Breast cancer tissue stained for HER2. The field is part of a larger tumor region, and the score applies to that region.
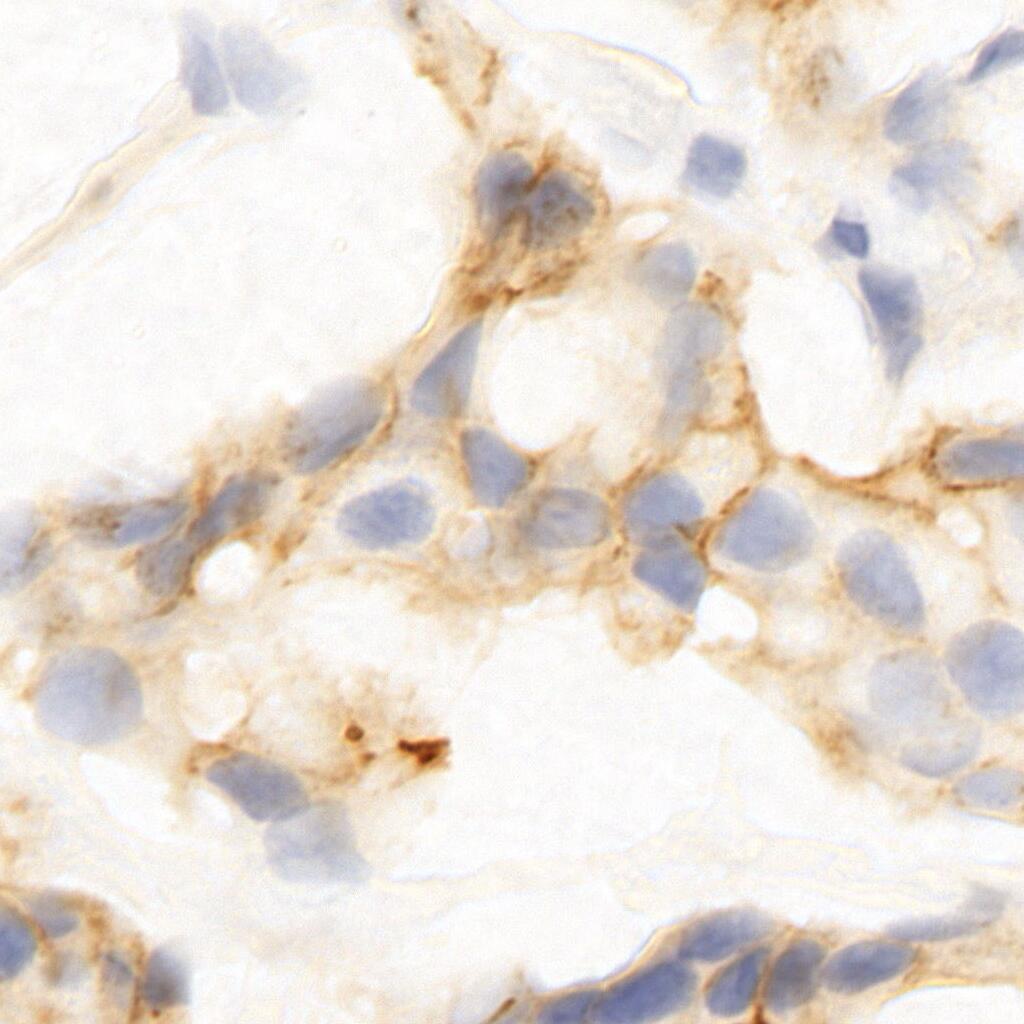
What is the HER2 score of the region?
The region scores 1+, which is negative.